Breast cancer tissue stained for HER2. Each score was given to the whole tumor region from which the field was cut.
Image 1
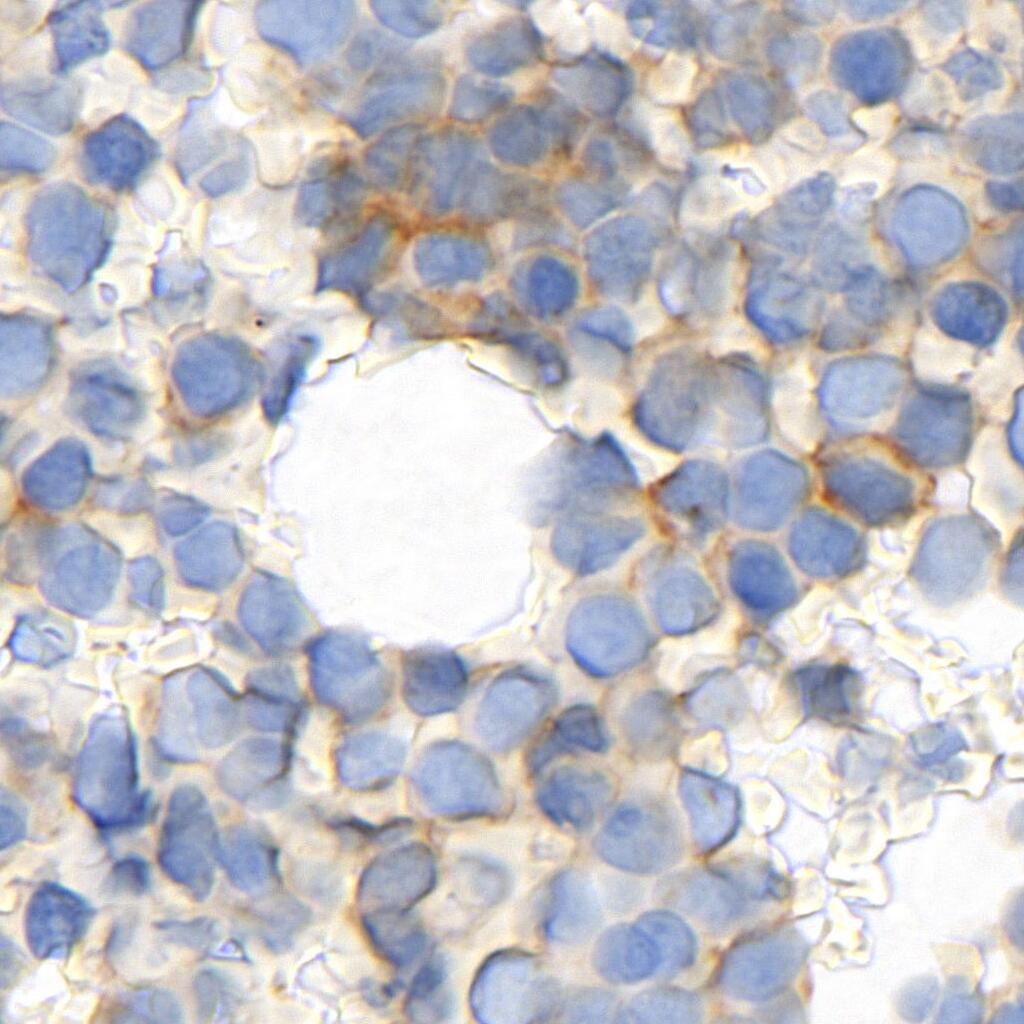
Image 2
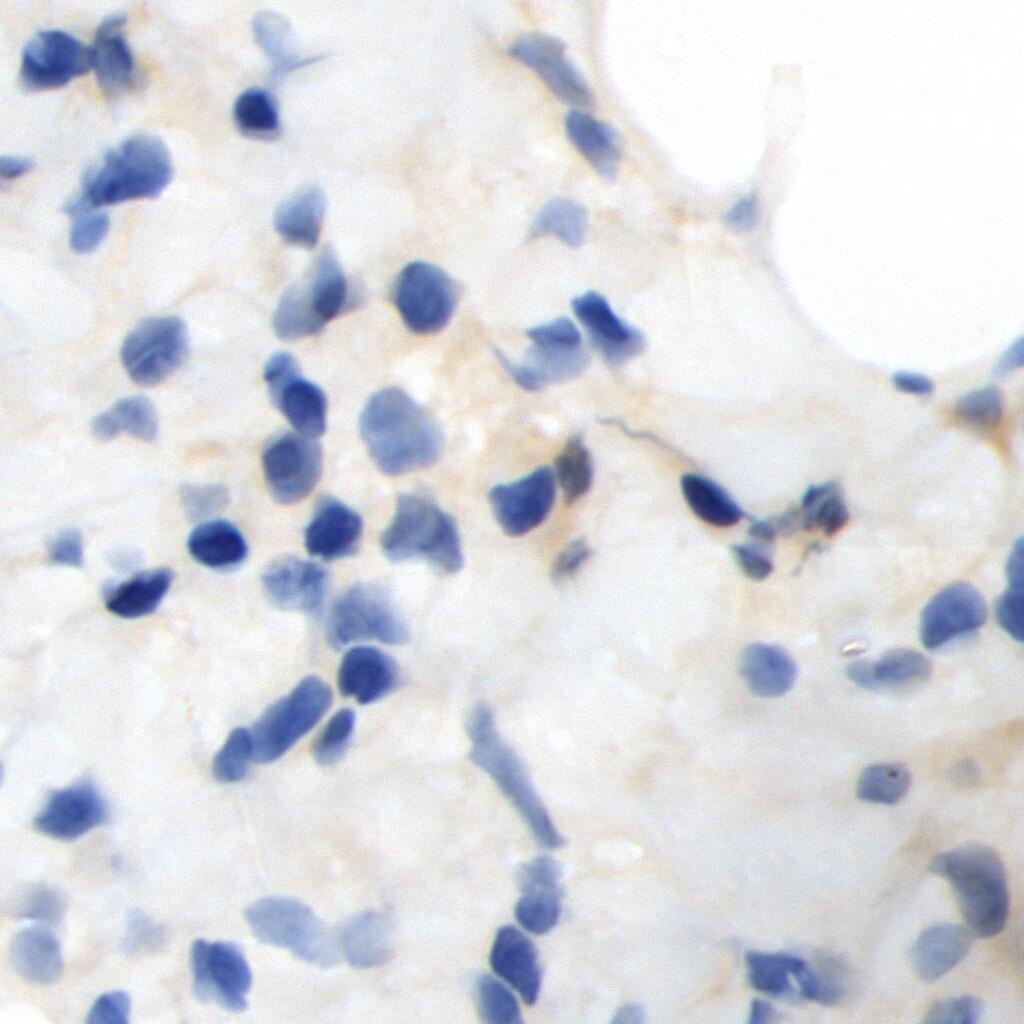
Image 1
HER2 score of the region: 1+
Interpretation: negative
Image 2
IHC score of the tumor region: 0
Interpretation: negative